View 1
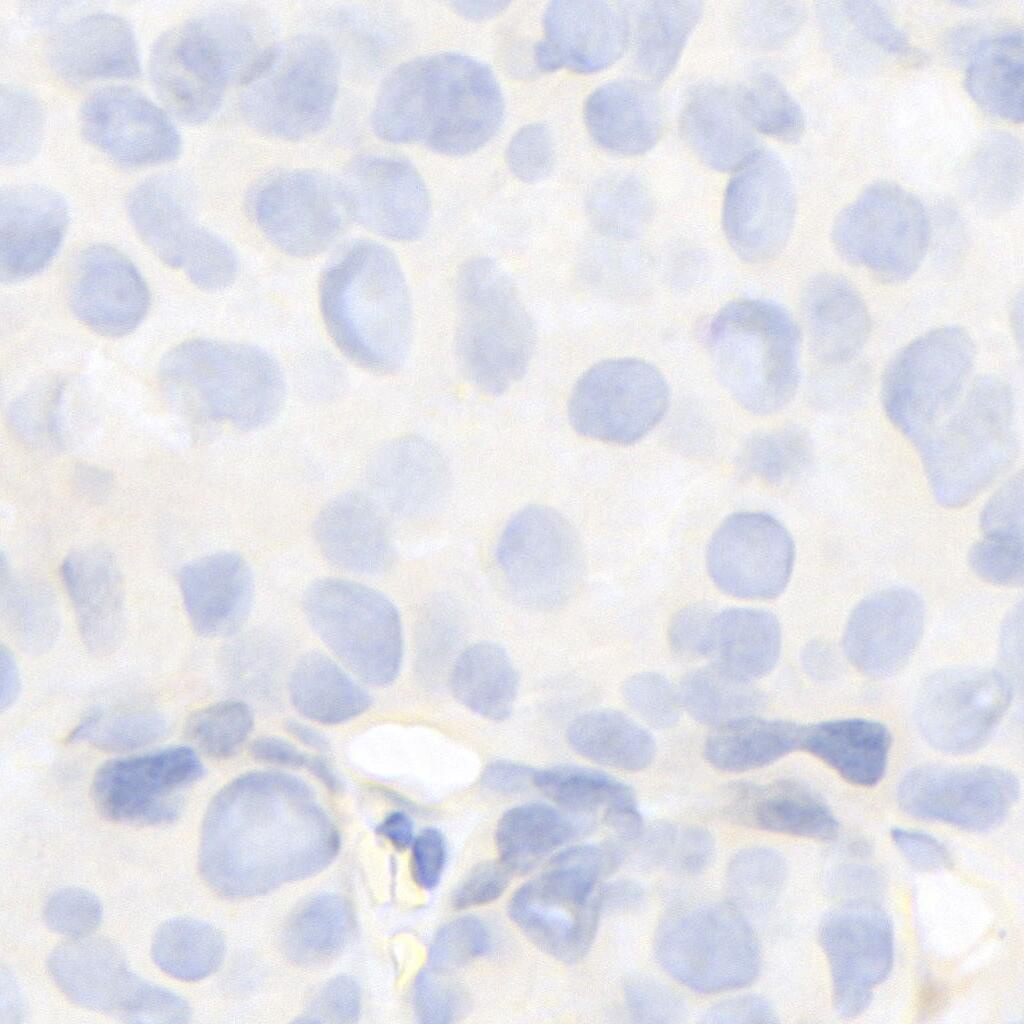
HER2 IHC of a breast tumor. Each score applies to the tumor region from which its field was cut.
IHC score of the tumor region: 0 (negative).
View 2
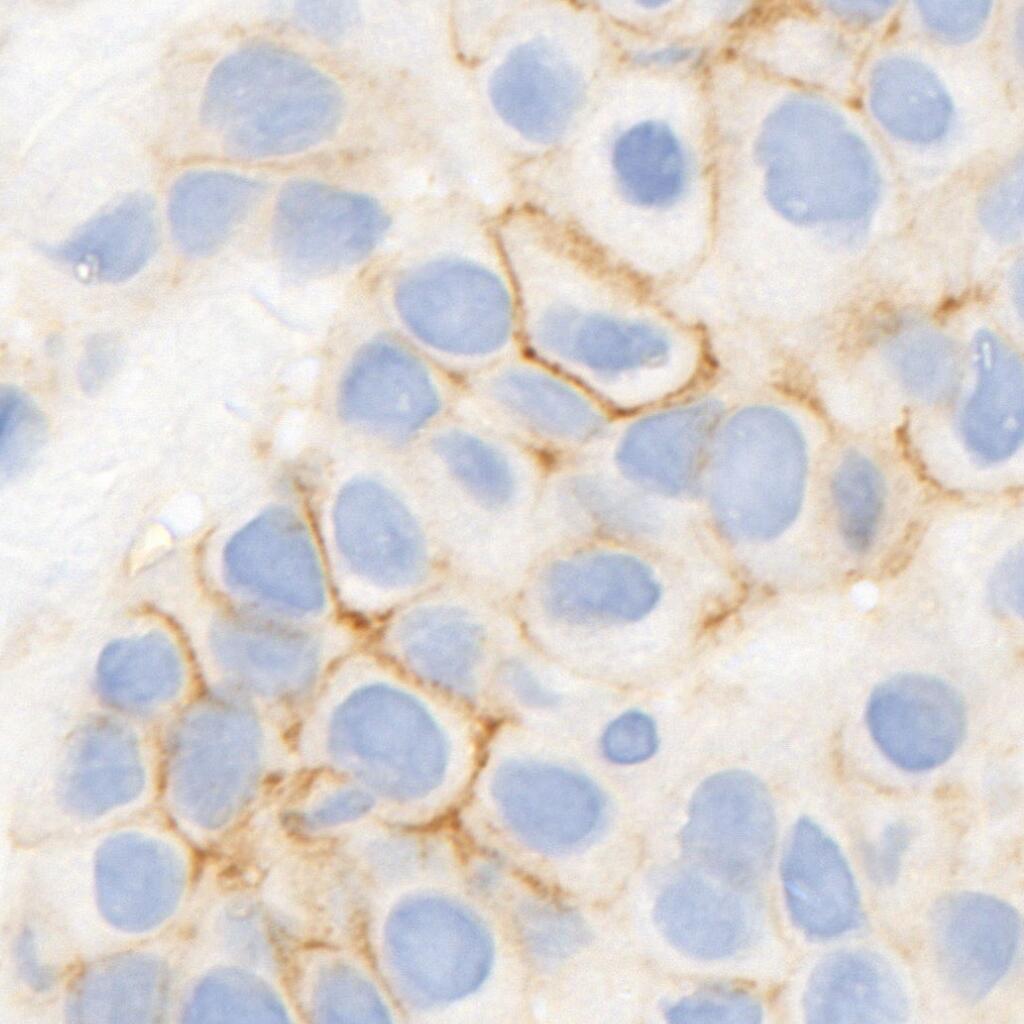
The region is negative for HER2 by immunohistochemistry (score 1+).